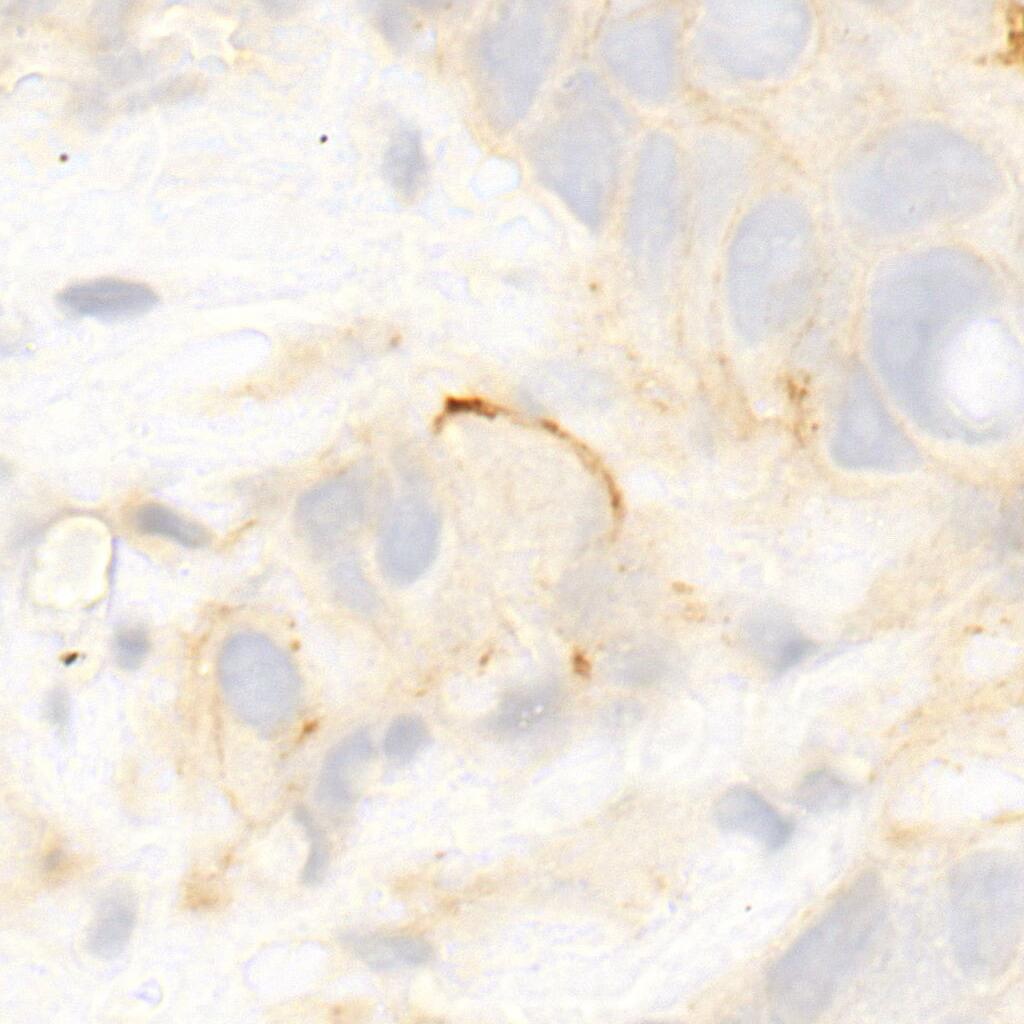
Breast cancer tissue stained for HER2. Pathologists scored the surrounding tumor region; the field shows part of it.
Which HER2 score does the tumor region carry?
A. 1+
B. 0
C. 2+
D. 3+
A. 1+